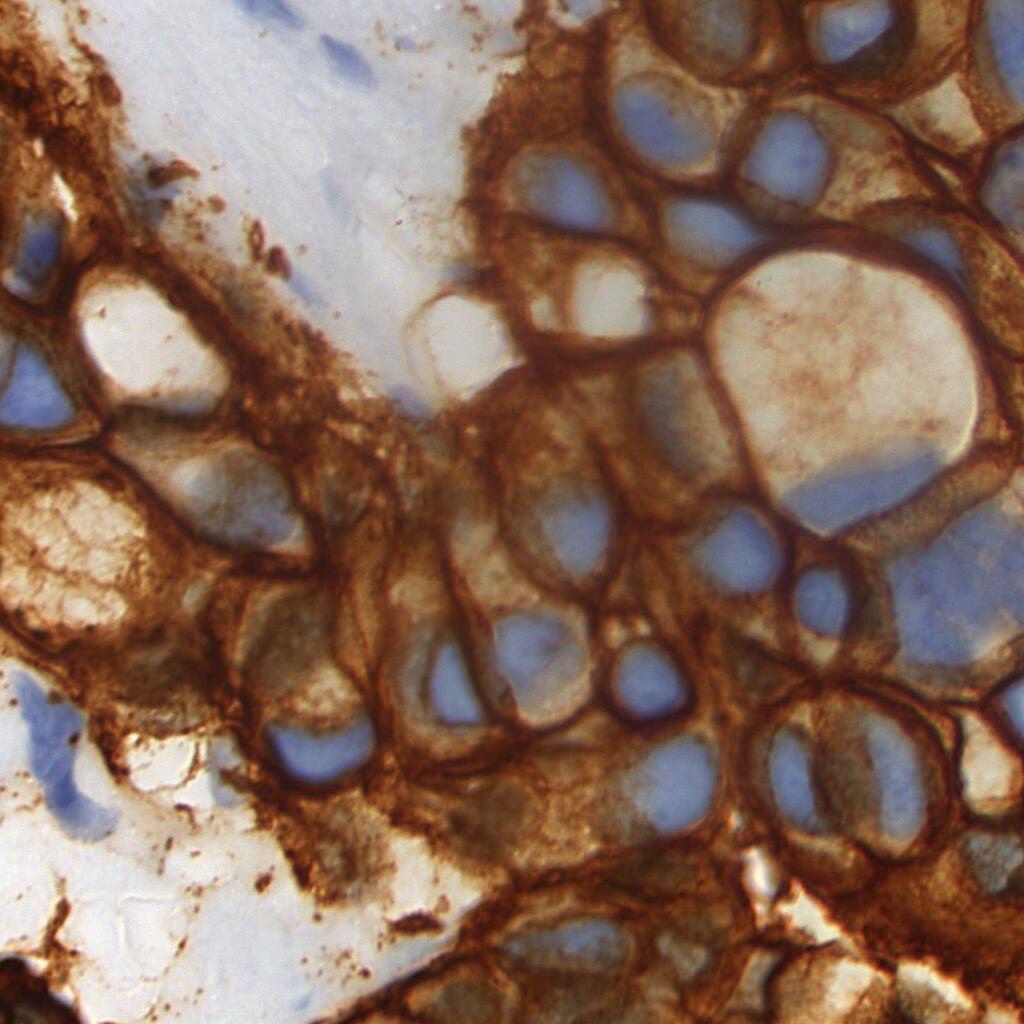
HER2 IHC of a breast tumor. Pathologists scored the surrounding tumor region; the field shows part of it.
Region's HER2 IHC score: 3+
Interpretation: positive